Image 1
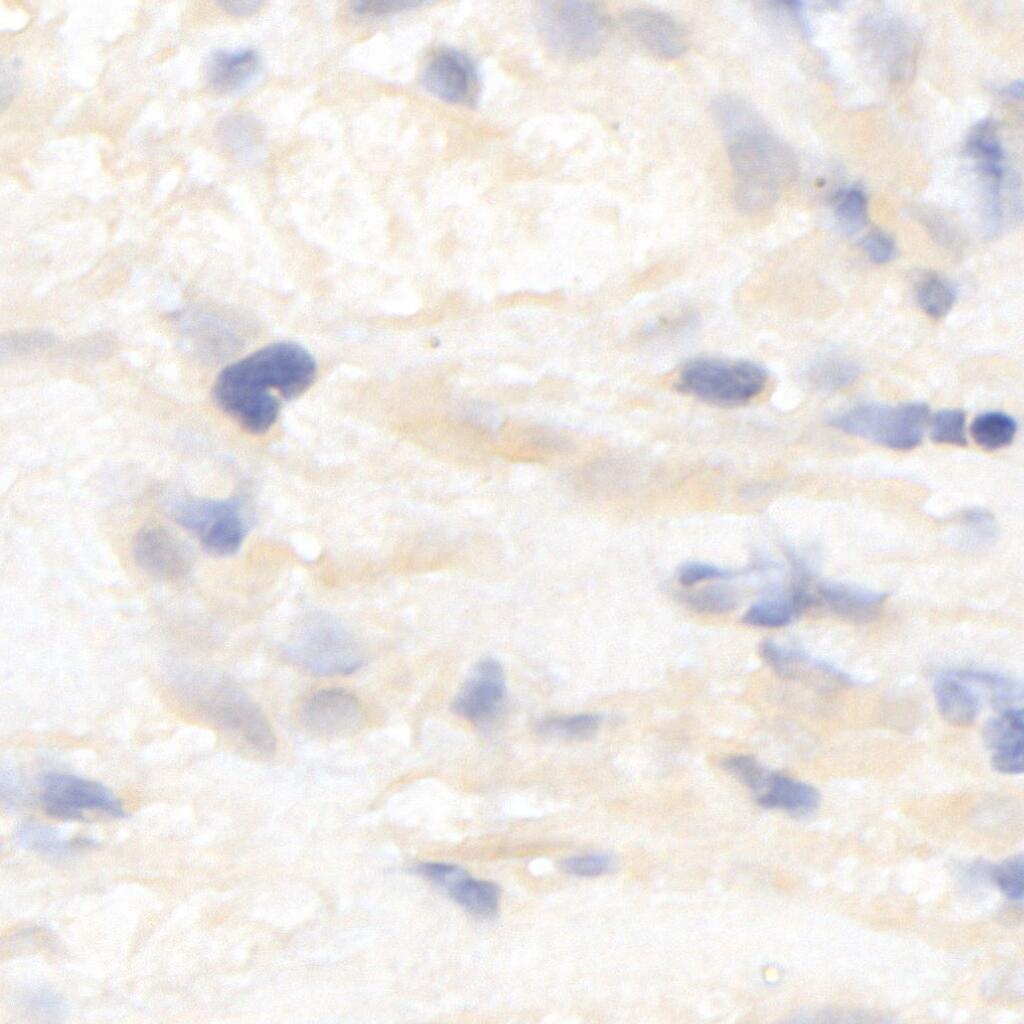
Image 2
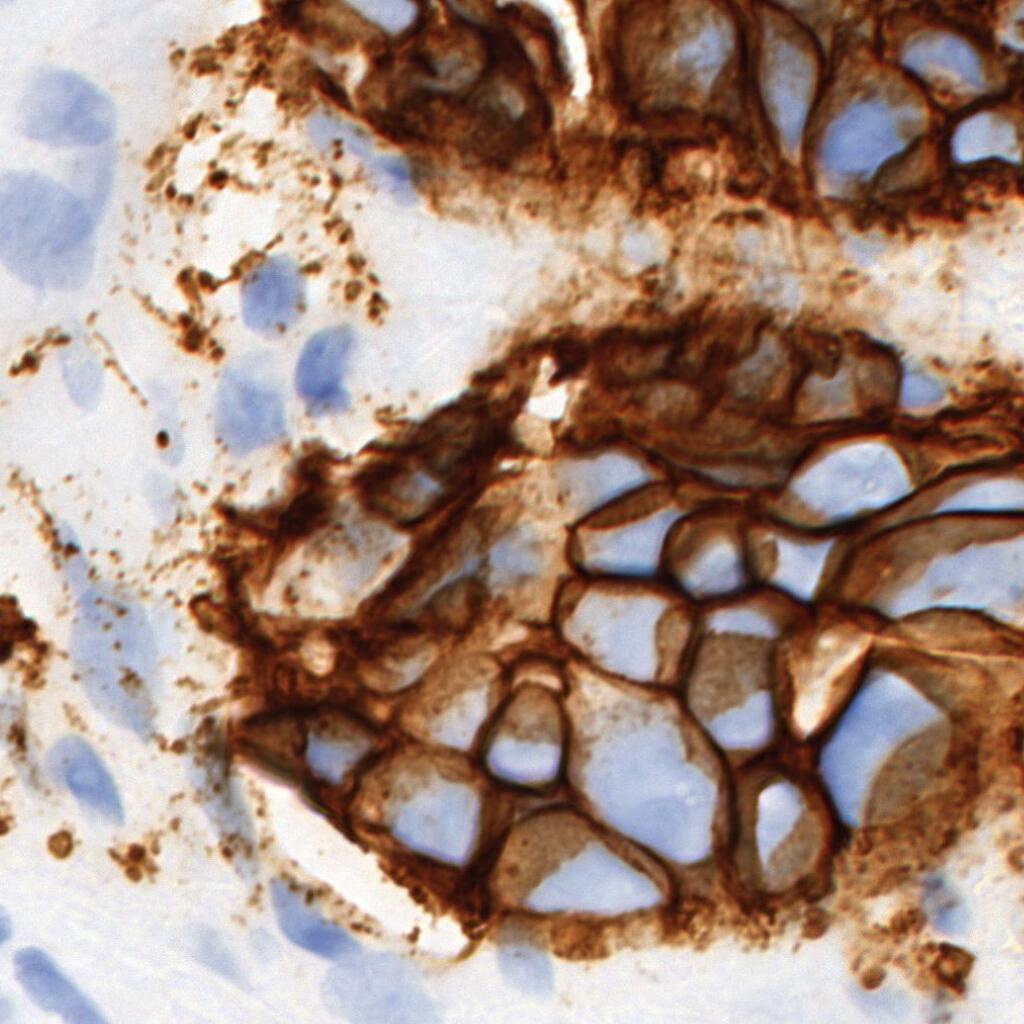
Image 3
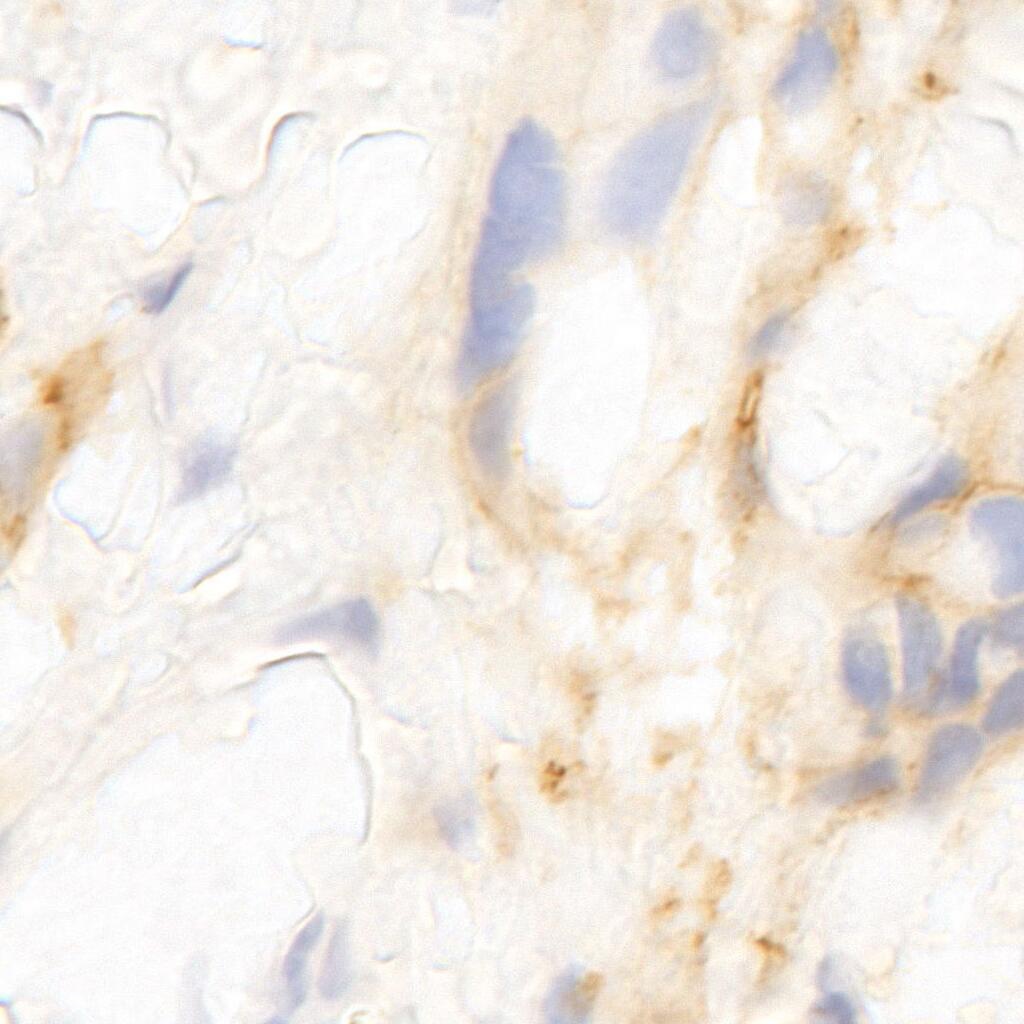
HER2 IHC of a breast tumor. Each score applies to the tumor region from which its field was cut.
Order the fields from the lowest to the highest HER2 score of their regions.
Image 1 (0), Image 3 (1+), Image 2 (3+).
Image 1: negative.
Image 2: positive.
Image 3: negative.